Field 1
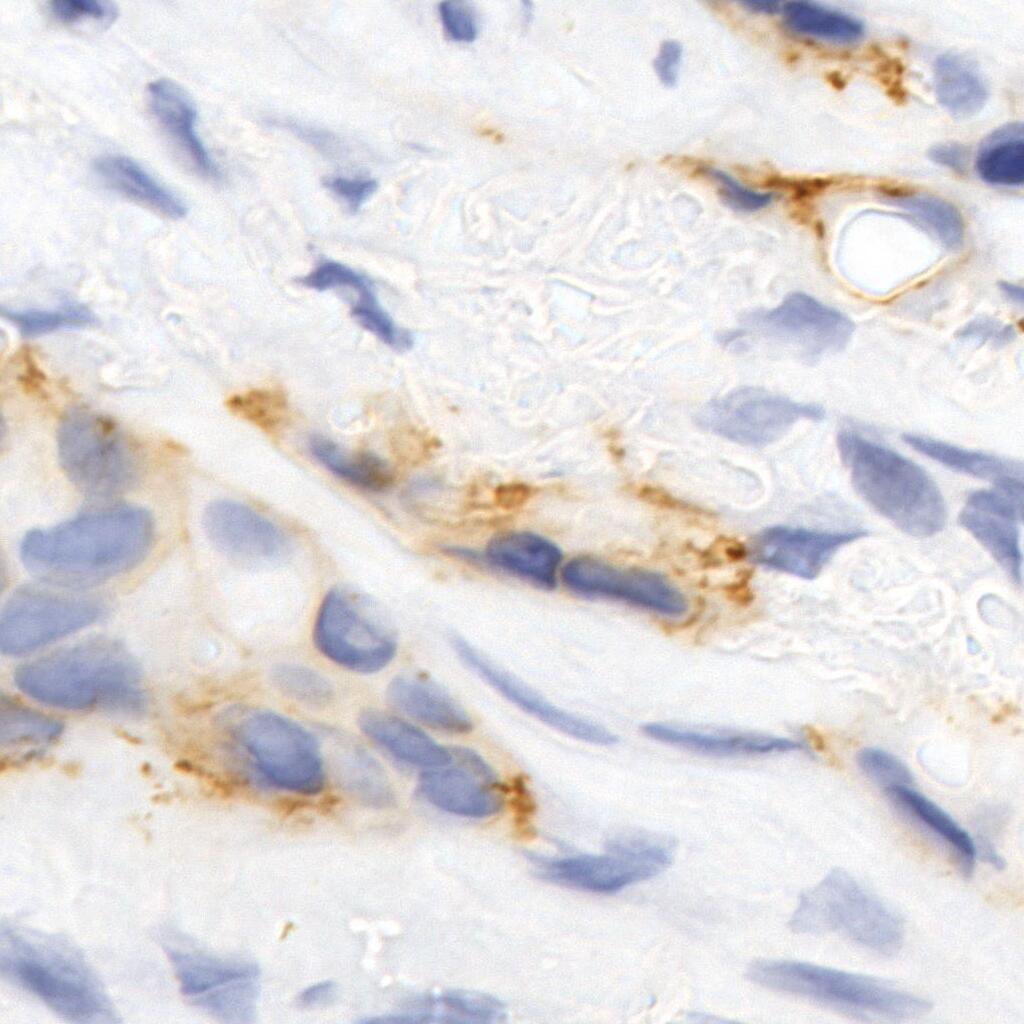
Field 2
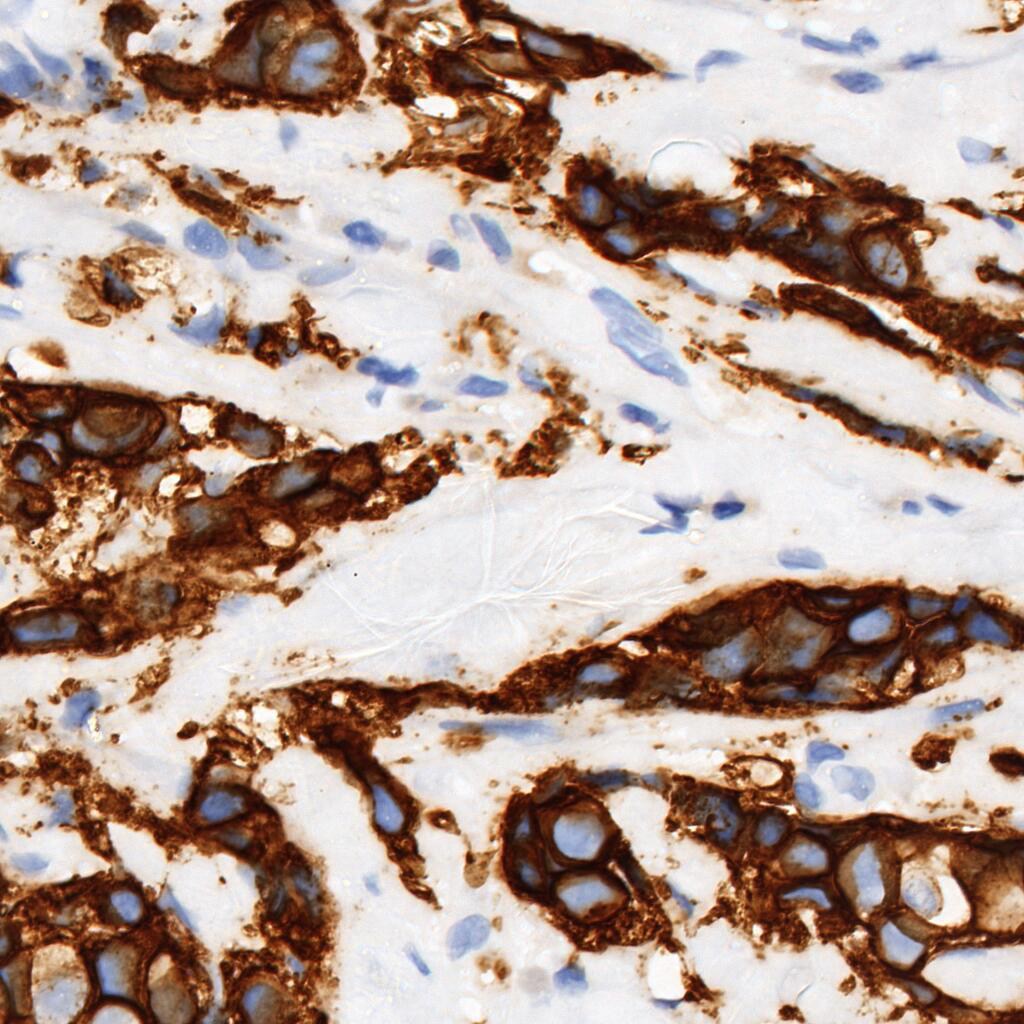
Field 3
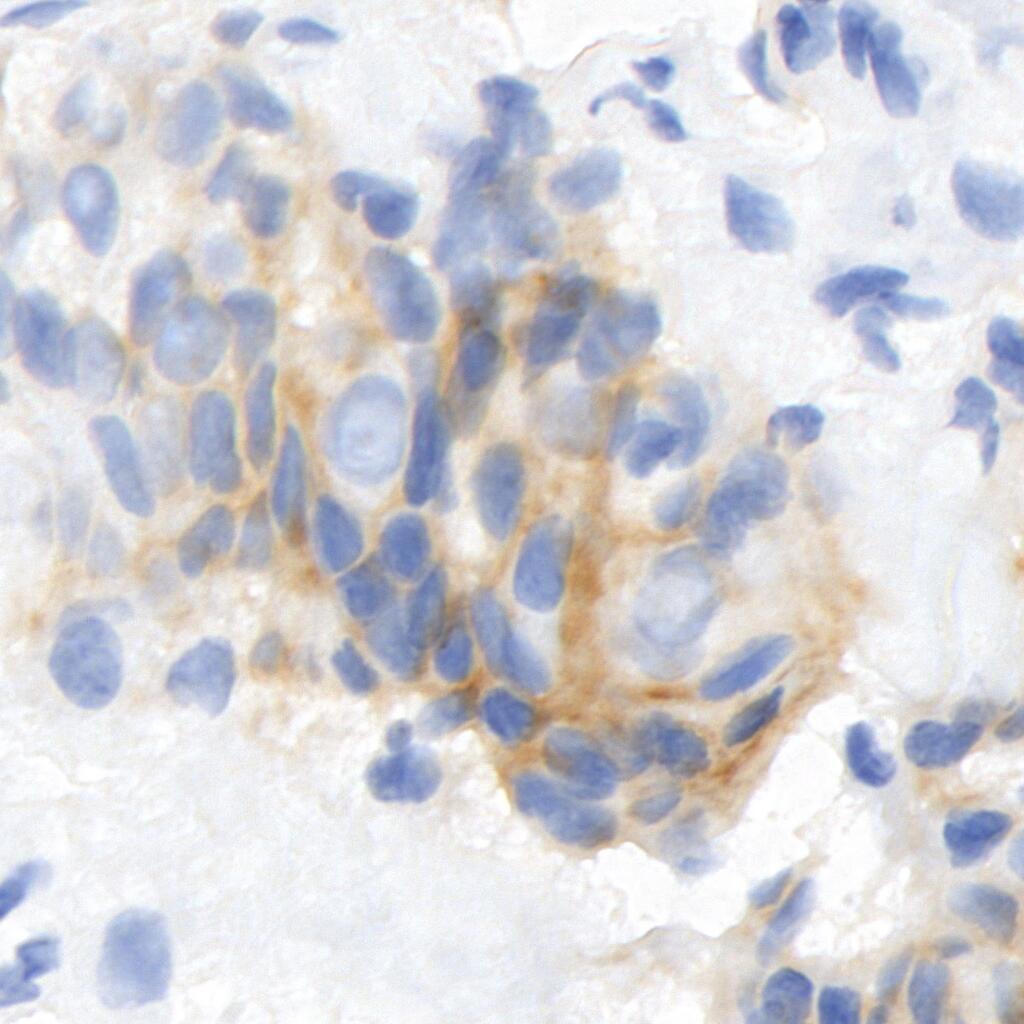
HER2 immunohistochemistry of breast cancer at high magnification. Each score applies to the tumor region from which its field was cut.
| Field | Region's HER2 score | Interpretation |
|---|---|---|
| 1 | 1+ | negative |
| 2 | 3+ | positive |
| 3 | 1+ | negative |